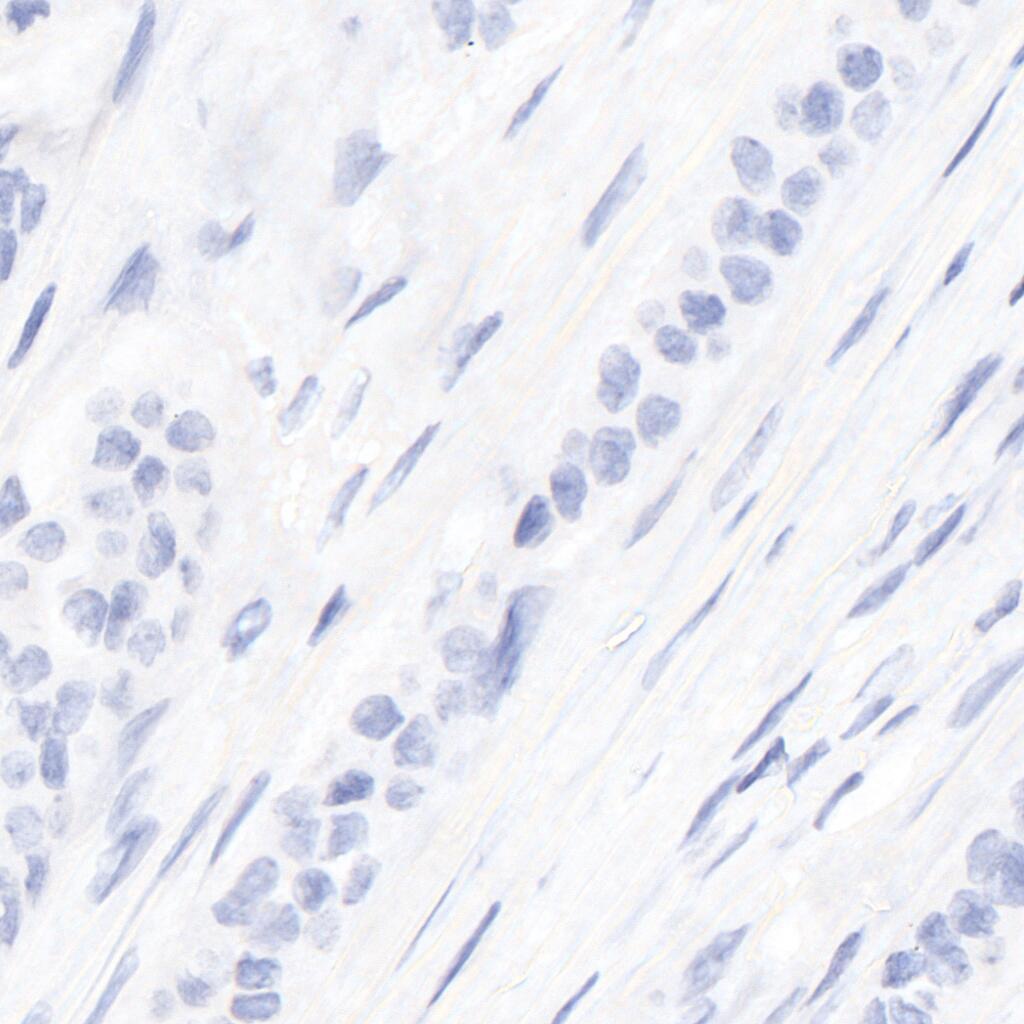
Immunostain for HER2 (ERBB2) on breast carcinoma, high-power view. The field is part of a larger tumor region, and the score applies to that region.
IHC score of the tumor region: 0
Interpretation: negative